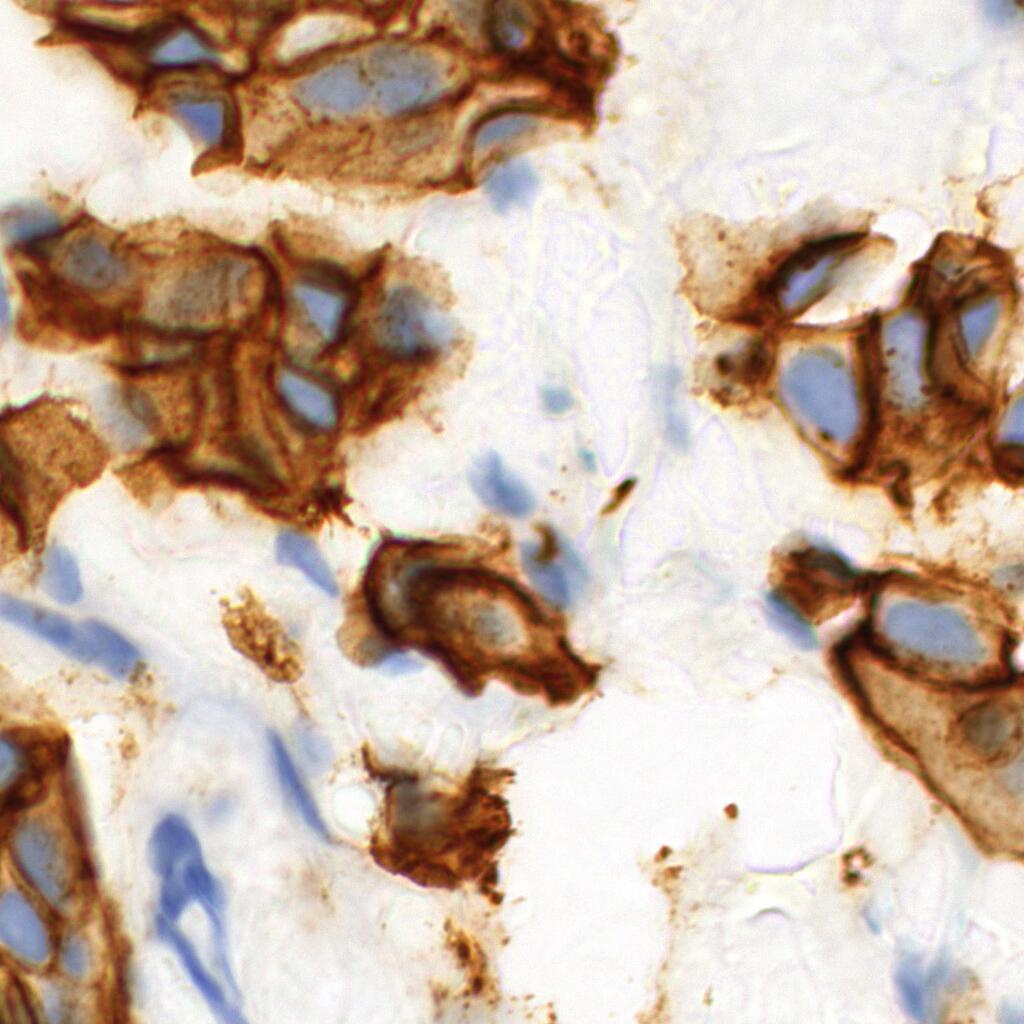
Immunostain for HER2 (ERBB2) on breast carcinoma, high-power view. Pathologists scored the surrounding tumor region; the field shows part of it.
Region's HER2 IHC score: 3+
Interpretation: positive